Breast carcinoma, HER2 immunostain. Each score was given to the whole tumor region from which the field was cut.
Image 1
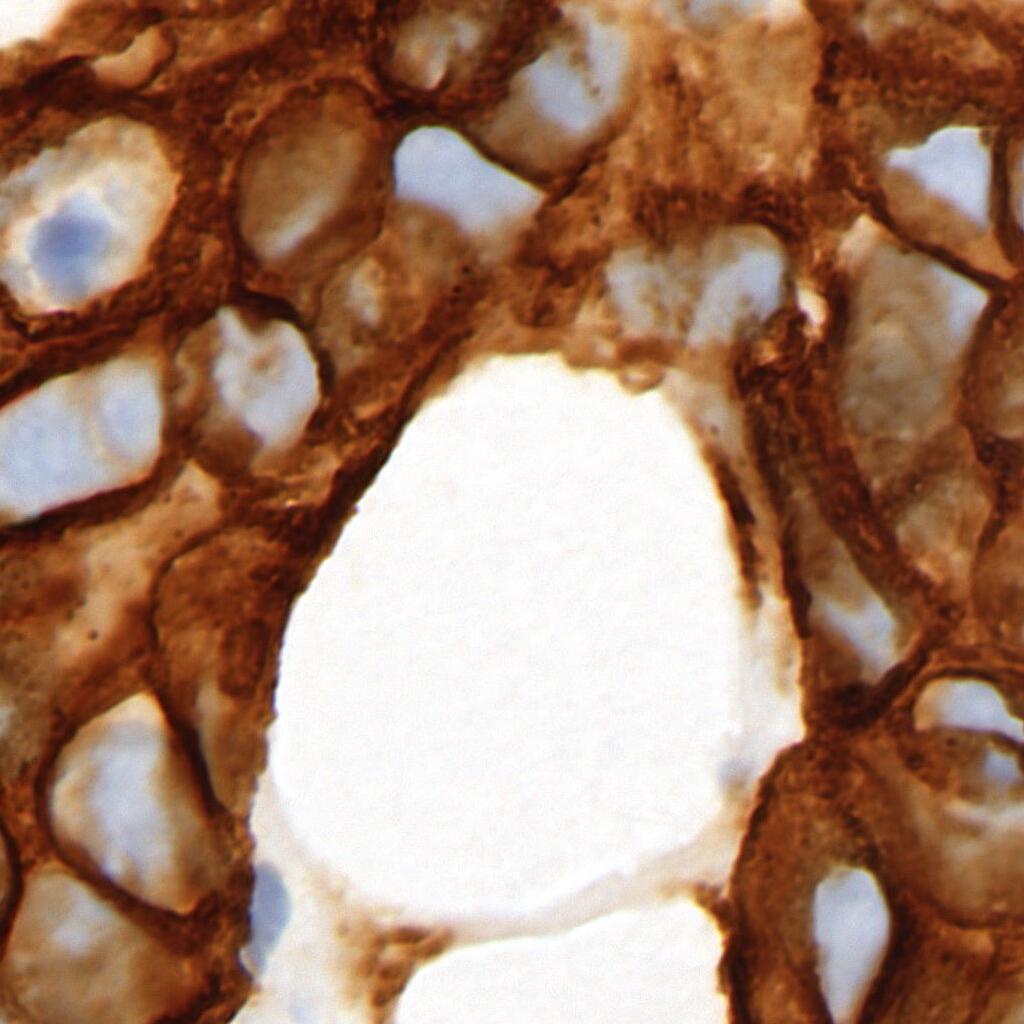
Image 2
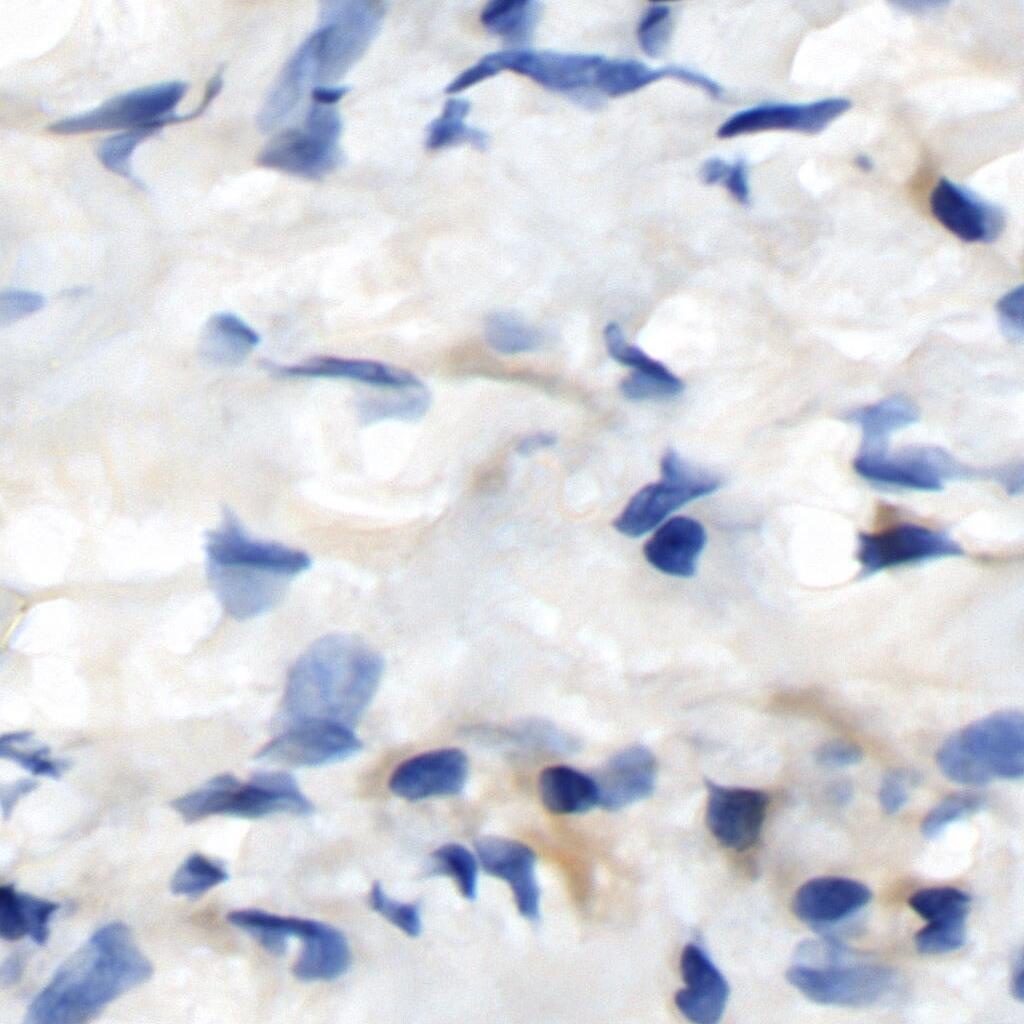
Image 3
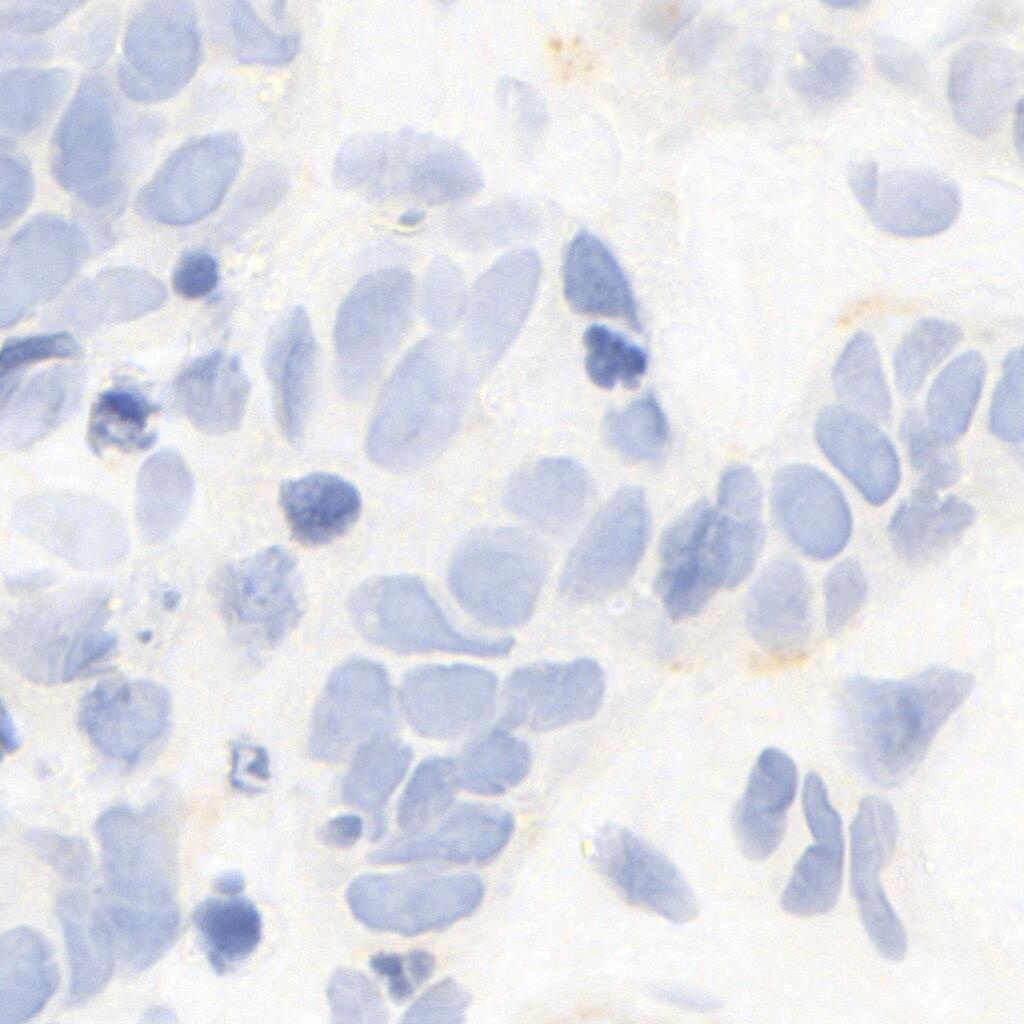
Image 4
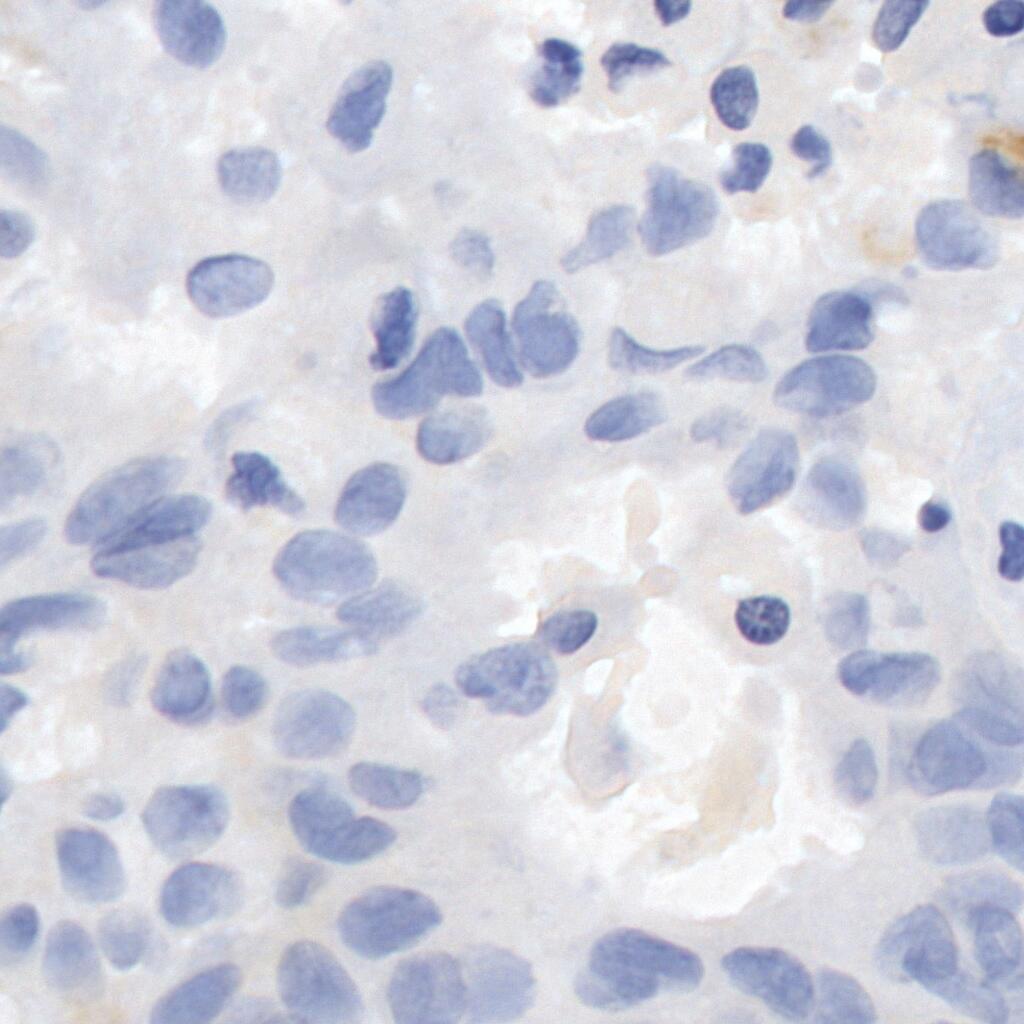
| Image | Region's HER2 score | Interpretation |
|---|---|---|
| 1 | 3+ | positive |
| 2 | 0 | negative |
| 3 | 0 | negative |
| 4 | 0 | negative |